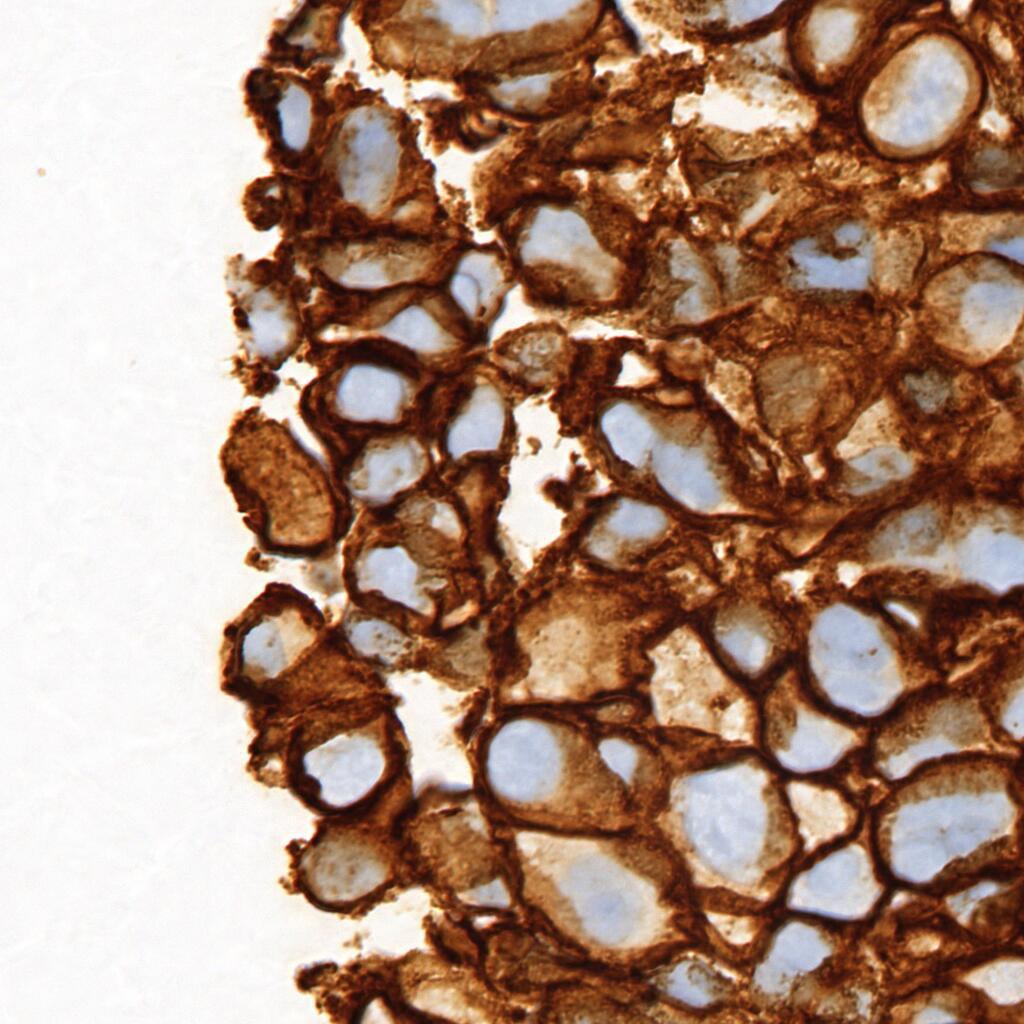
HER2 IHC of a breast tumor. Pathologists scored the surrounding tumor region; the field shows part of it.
IHC score of the tumor region: 3+, positive.